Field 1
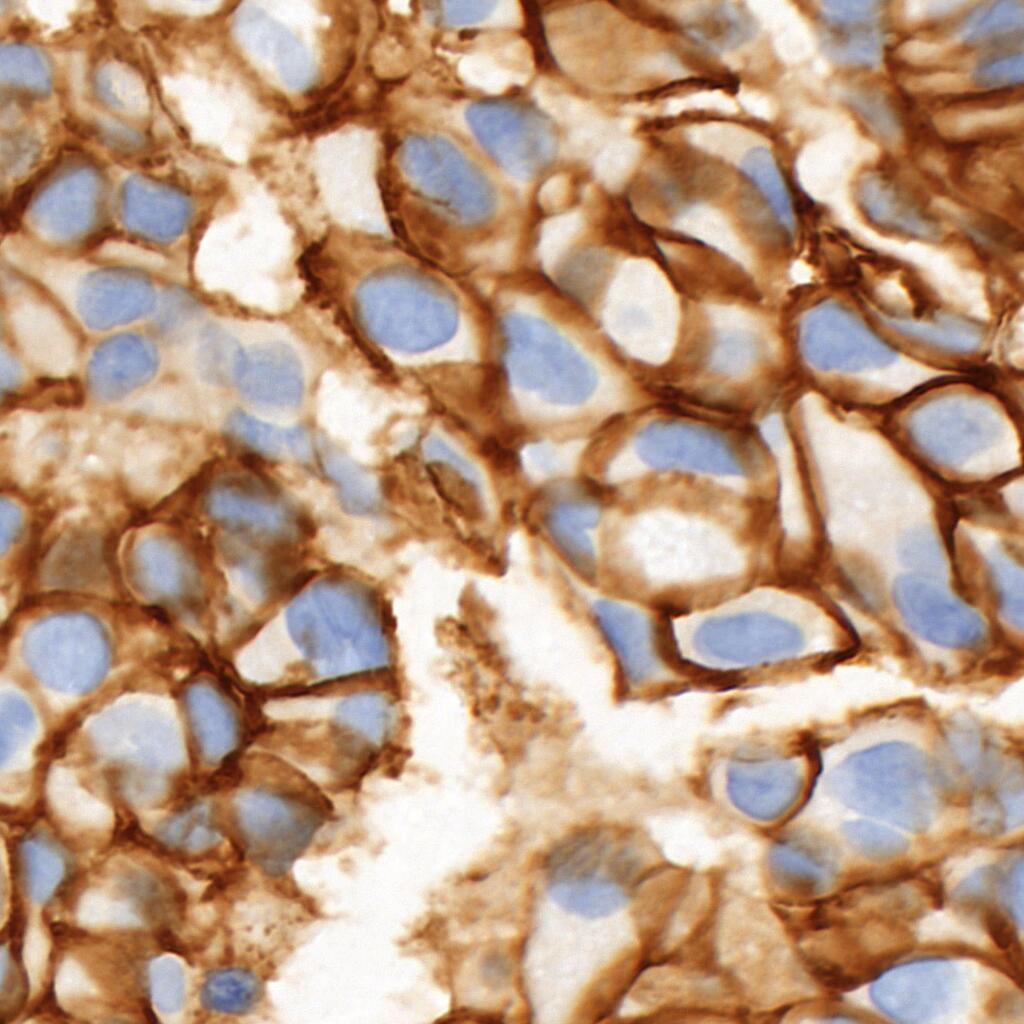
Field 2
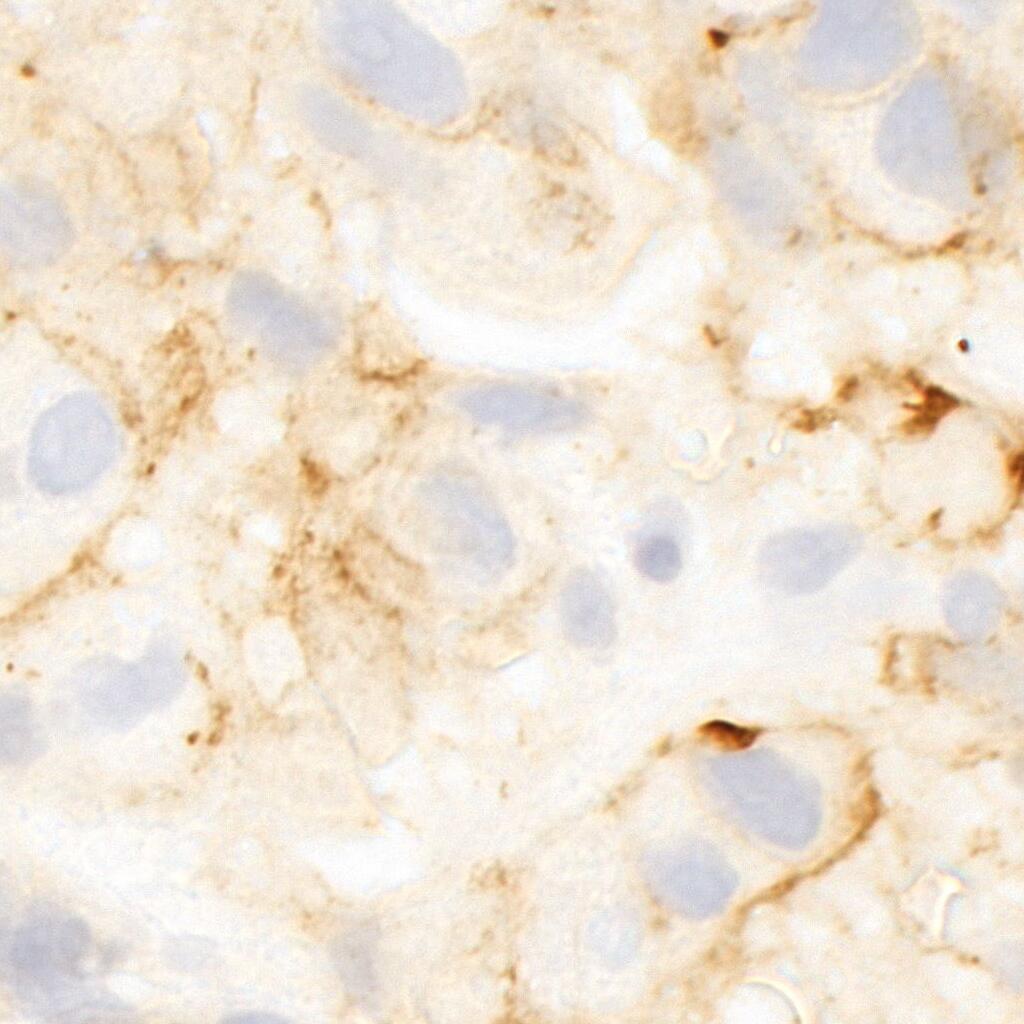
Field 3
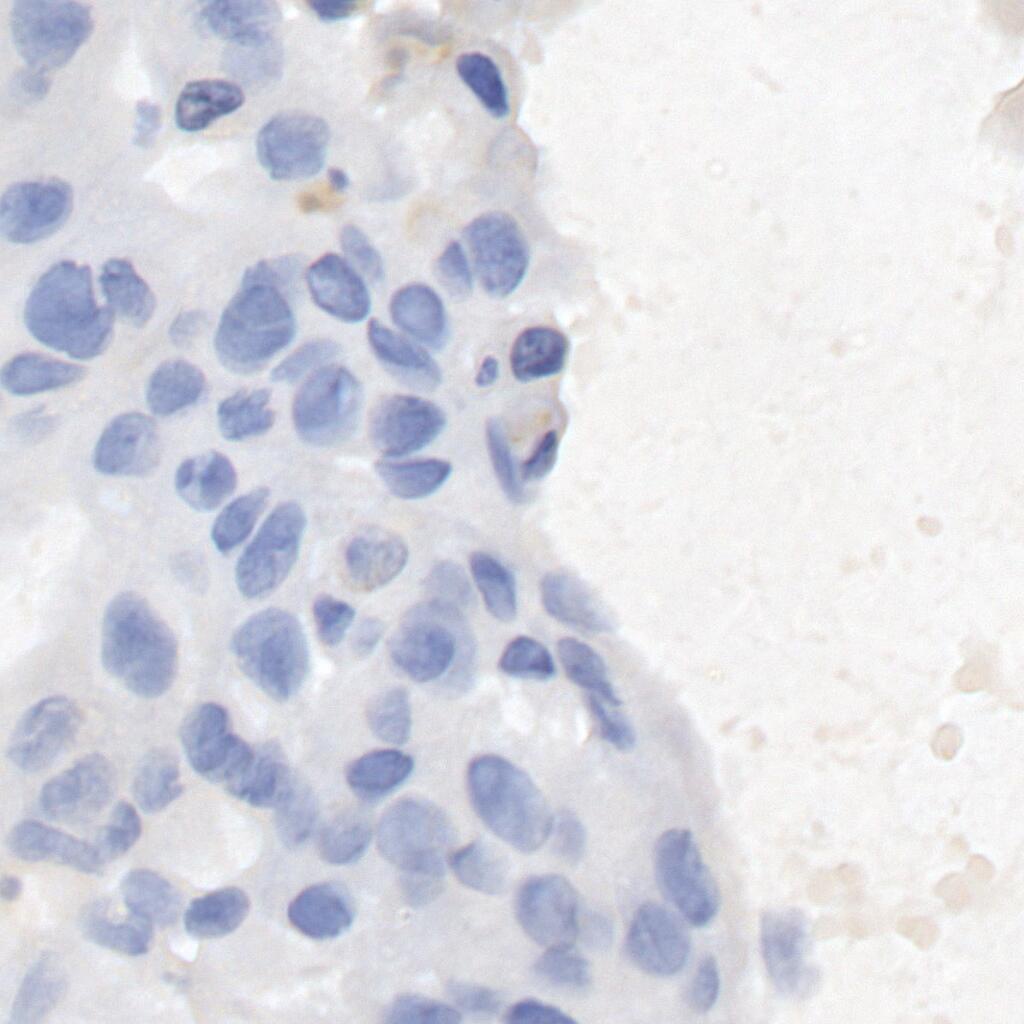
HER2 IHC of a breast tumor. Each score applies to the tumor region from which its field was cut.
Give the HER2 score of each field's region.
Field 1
The region scores 3+, a score defined as intense, complete circumferential membrane staining in over 10% of tumor cells. The result is positive.
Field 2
The region is negative for HER2 by immunohistochemistry (score 1+).
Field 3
HER2 score of the region: 0 (negative).